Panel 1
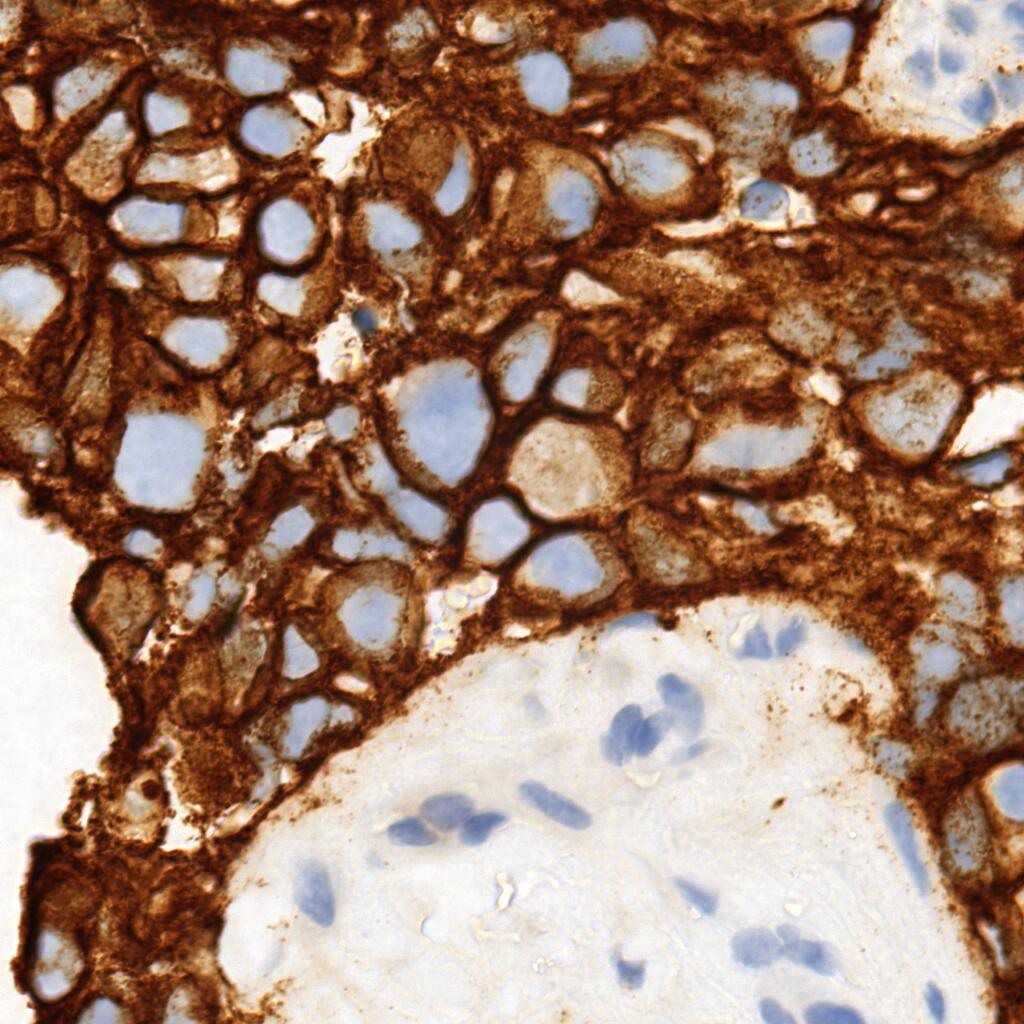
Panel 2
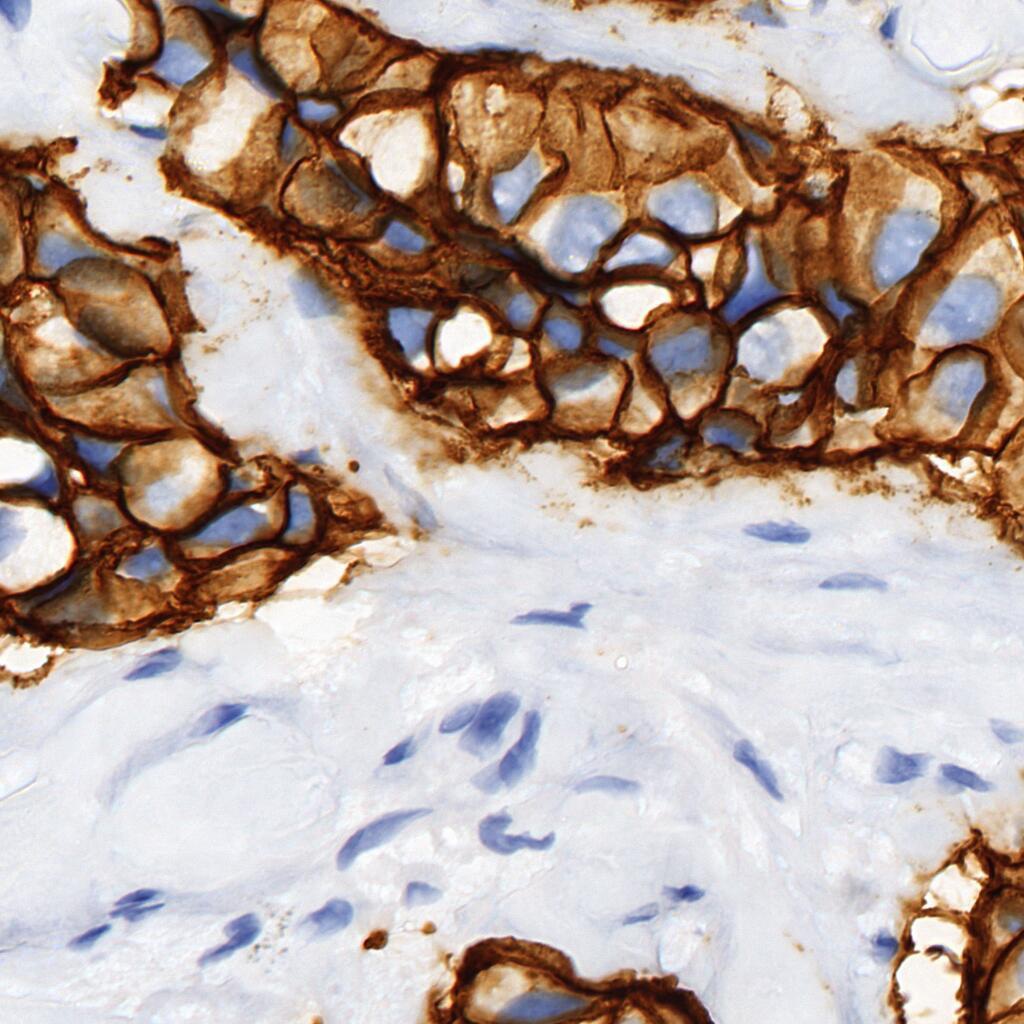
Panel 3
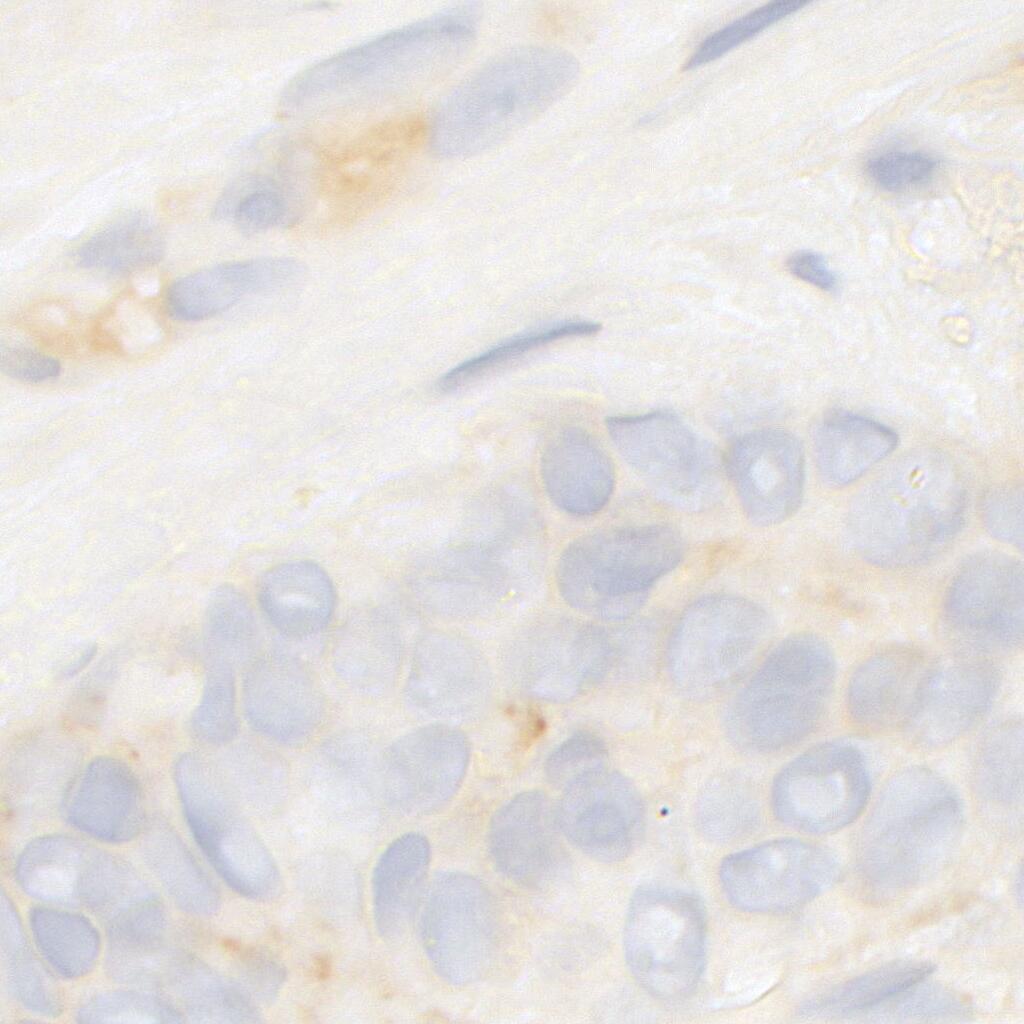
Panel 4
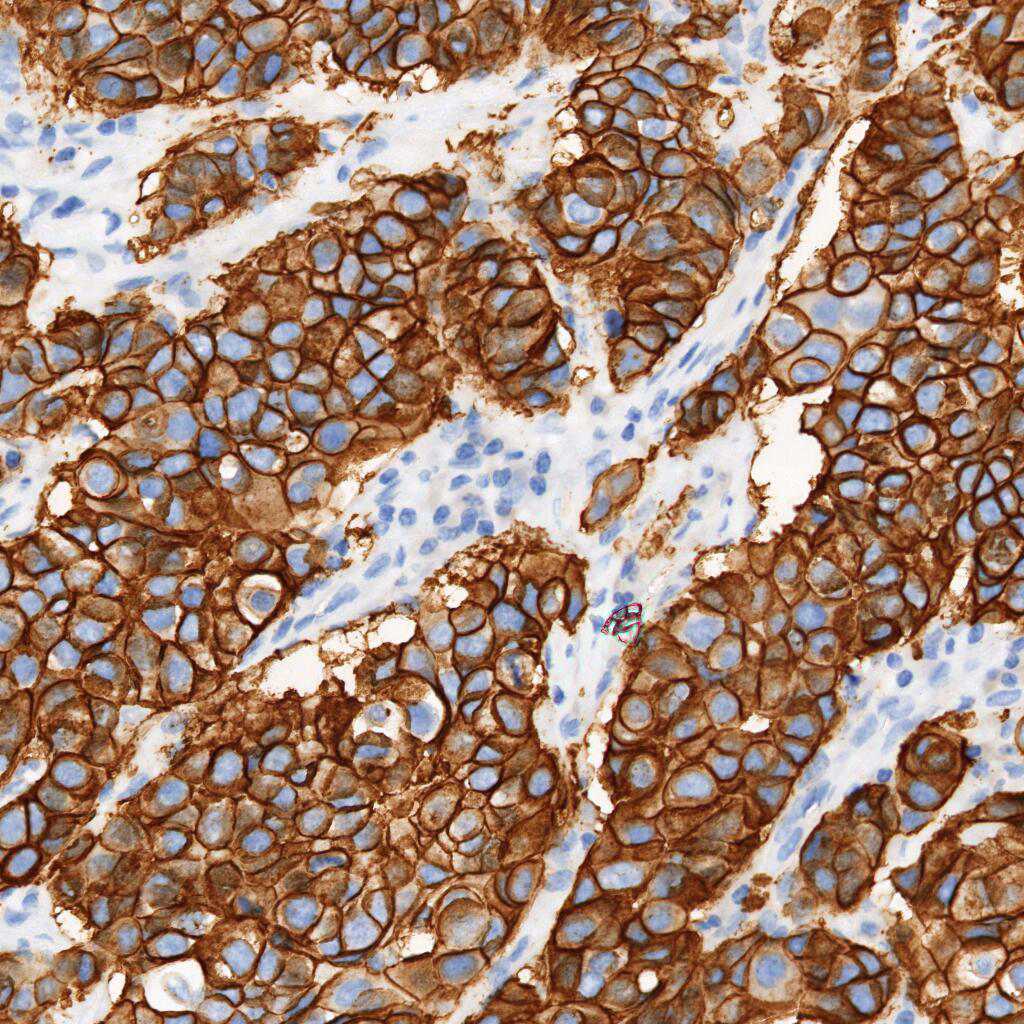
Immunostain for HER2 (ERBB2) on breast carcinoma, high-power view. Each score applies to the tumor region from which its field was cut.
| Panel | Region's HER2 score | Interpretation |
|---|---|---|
| 1 | 3+ | positive |
| 2 | 3+ | positive |
| 3 | 0 | negative |
| 4 | 3+ | positive |